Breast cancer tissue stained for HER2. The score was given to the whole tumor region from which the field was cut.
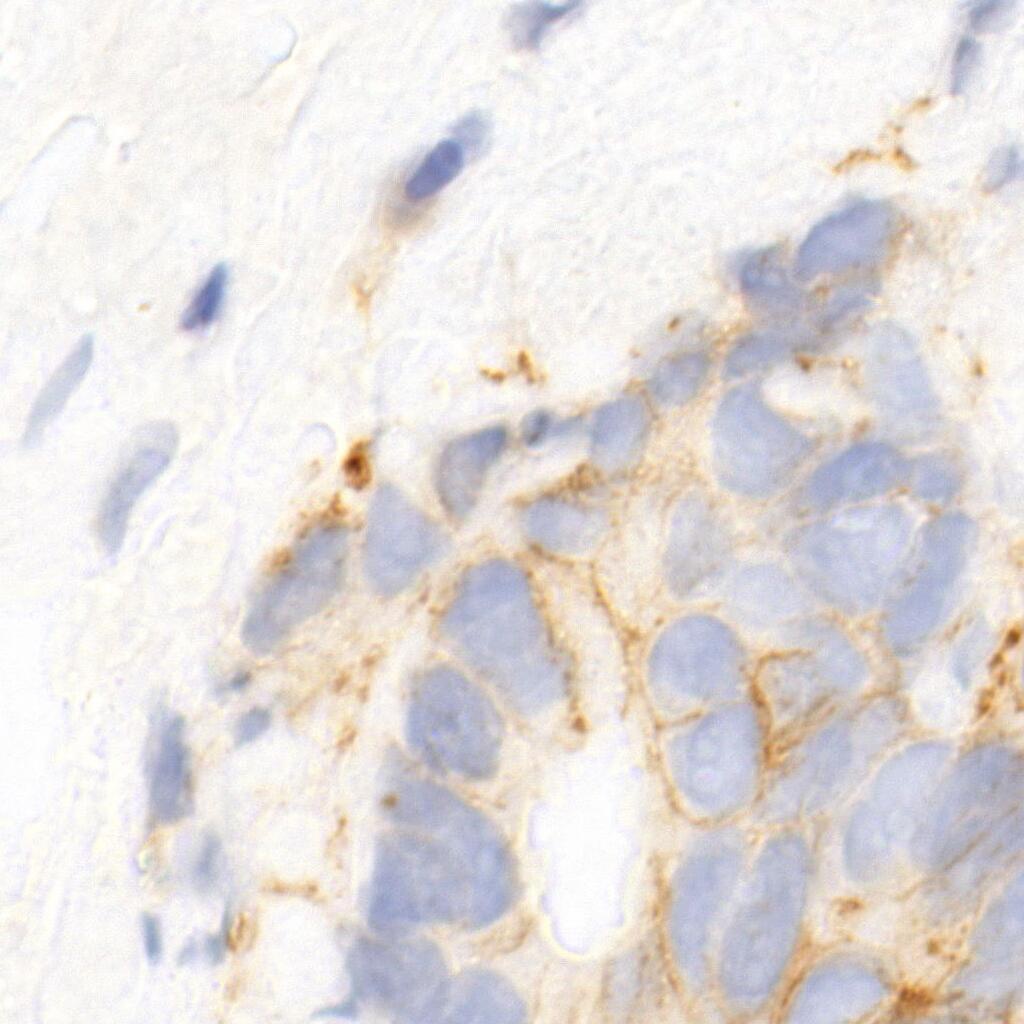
HER2 score of the region: 1+
Interpretation: negative